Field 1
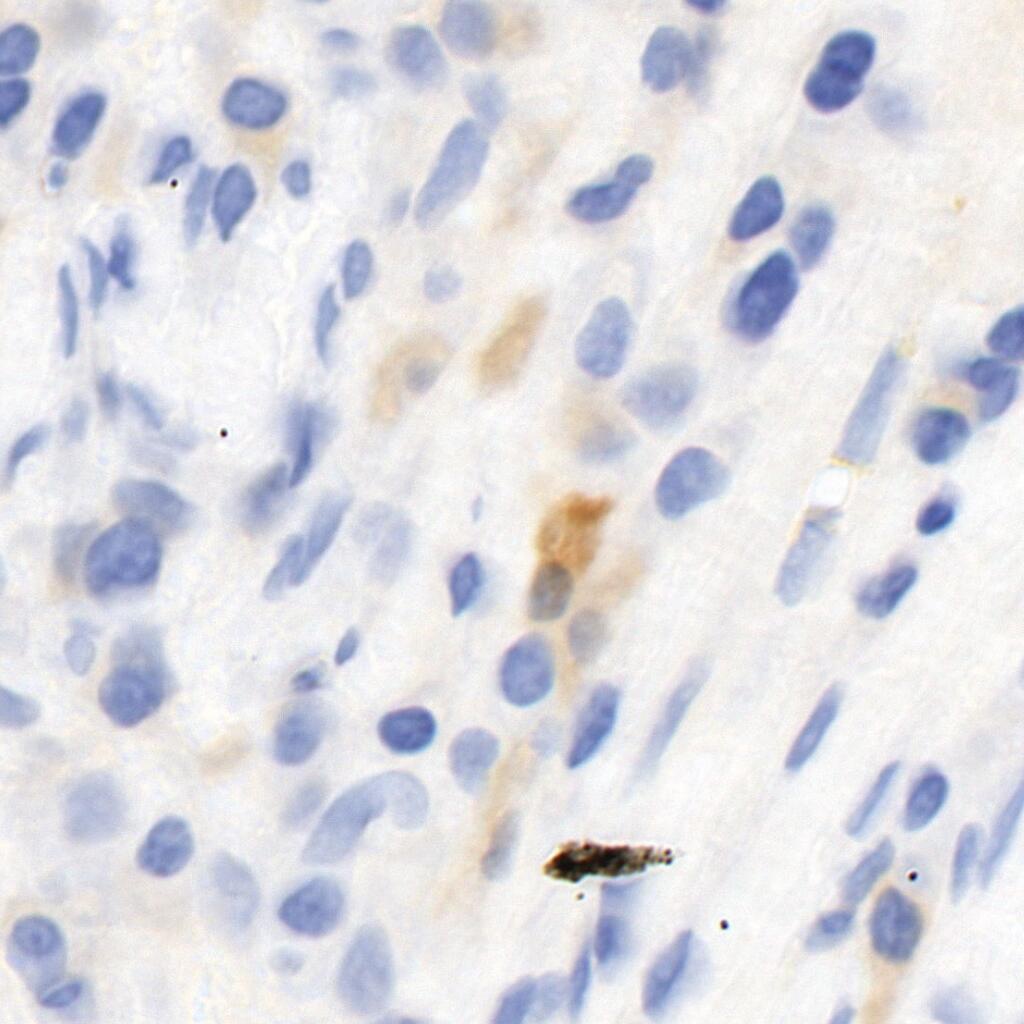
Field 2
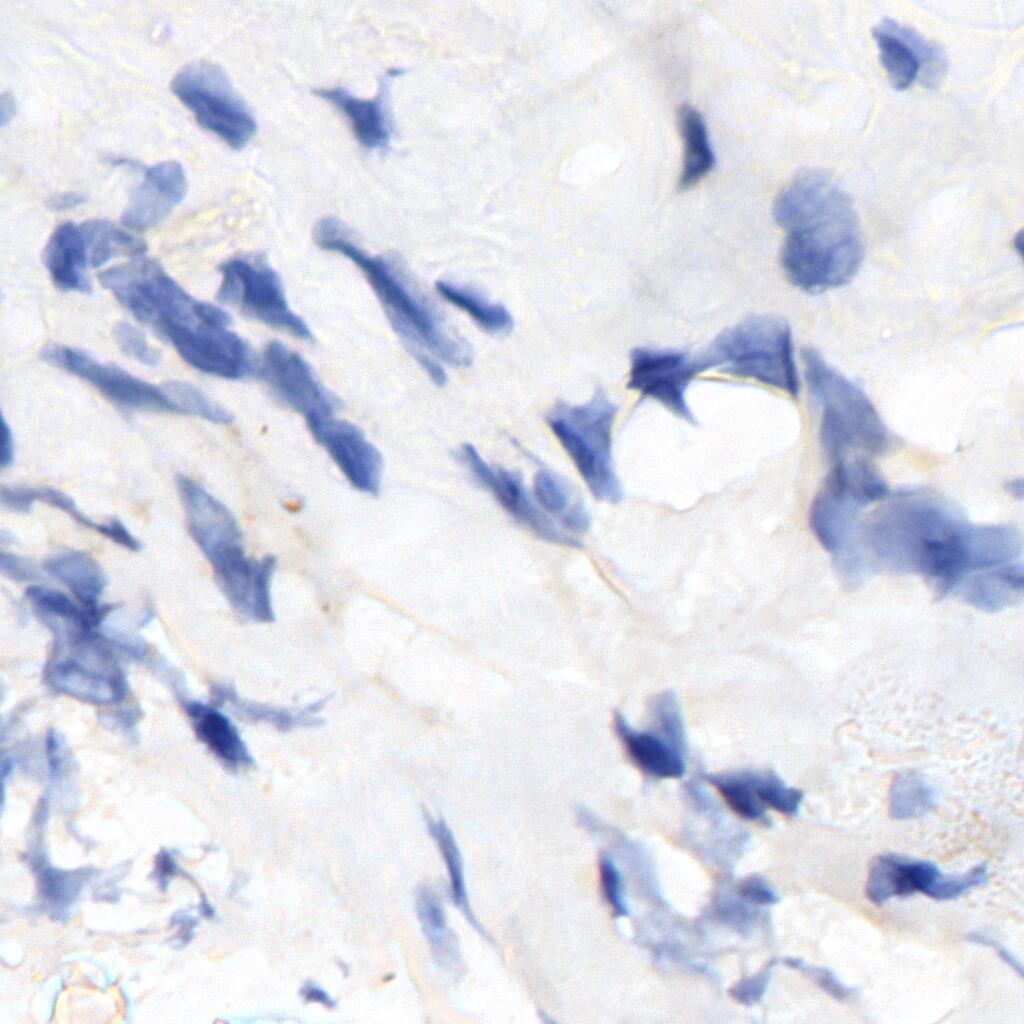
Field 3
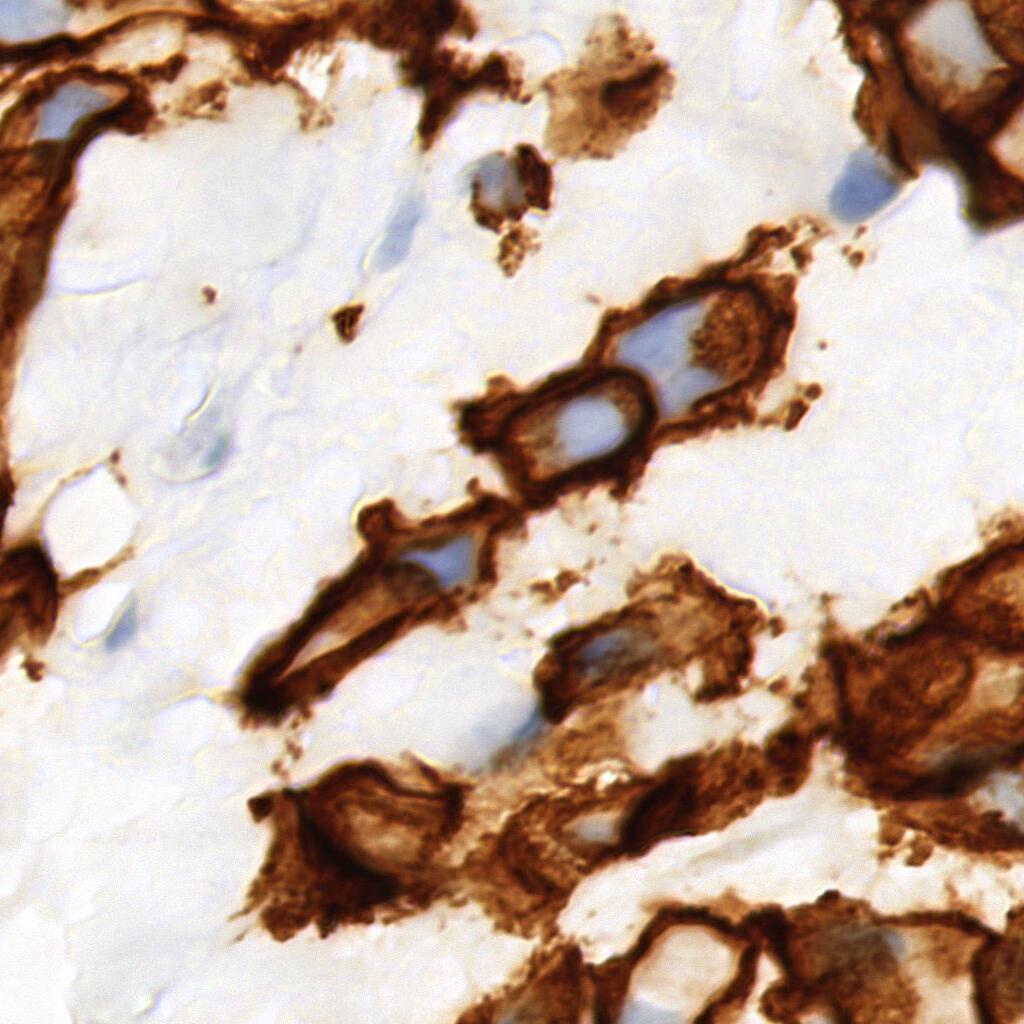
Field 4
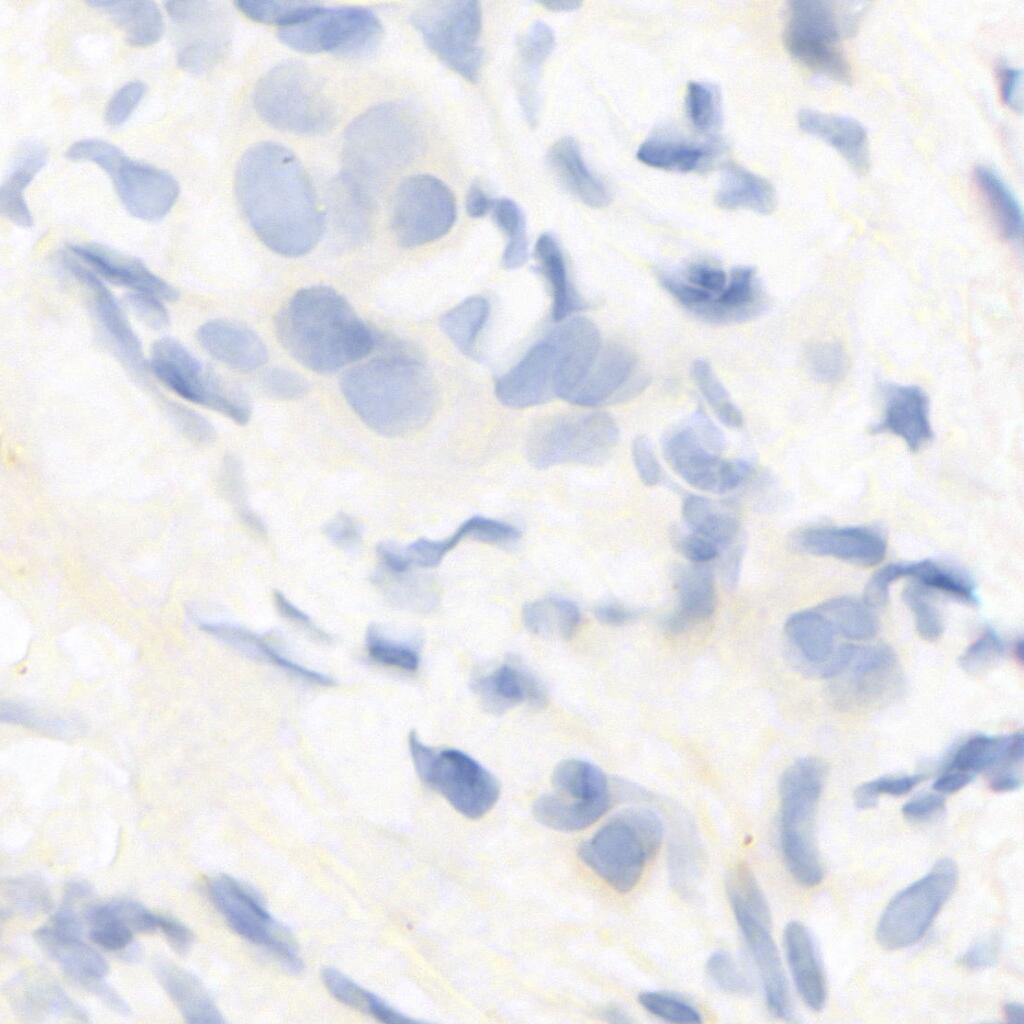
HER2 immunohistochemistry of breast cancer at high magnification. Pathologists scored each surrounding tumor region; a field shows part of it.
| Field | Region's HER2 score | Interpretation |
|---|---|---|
| 1 | 0 | negative |
| 2 | 0 | negative |
| 3 | 3+ | positive |
| 4 | 0 | negative |